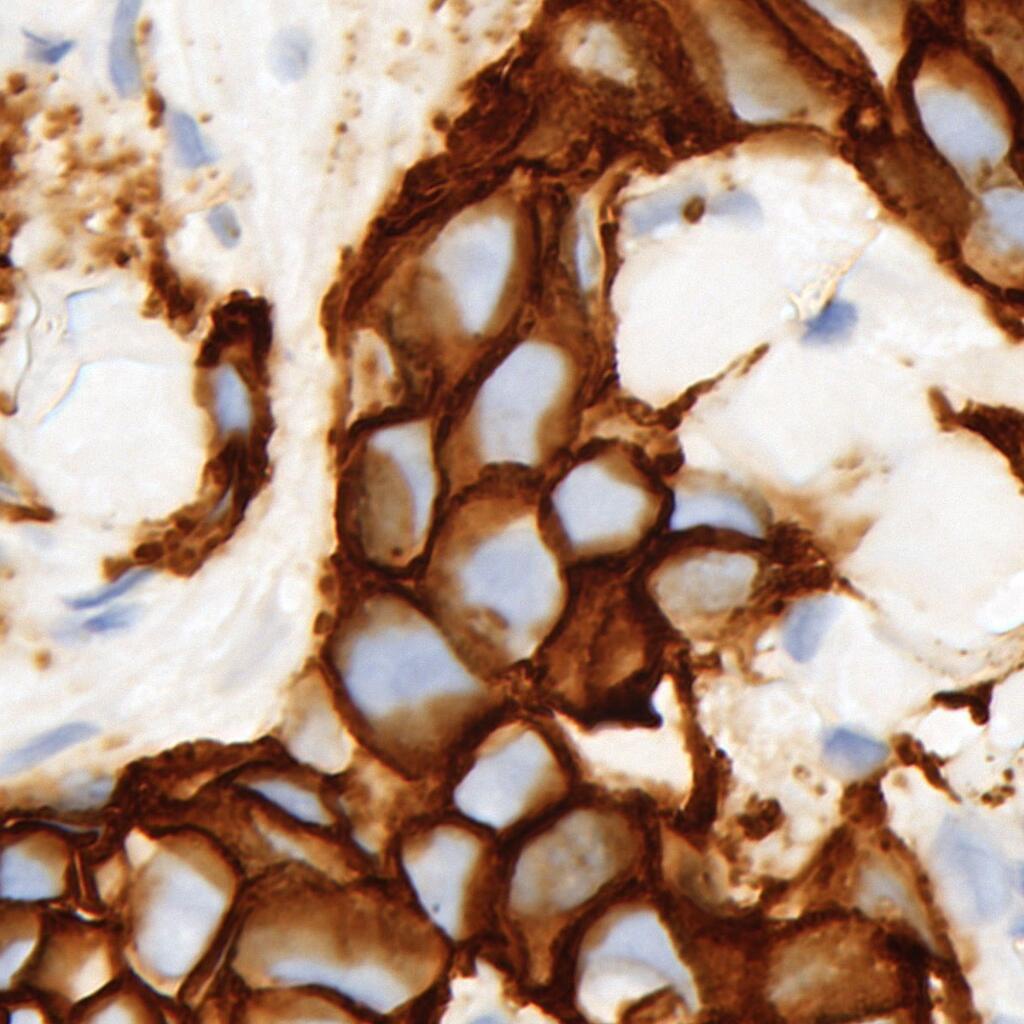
Breast carcinoma, HER2 immunostain.
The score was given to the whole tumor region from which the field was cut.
IHC score of the tumor region: 3+
Interpretation: positive